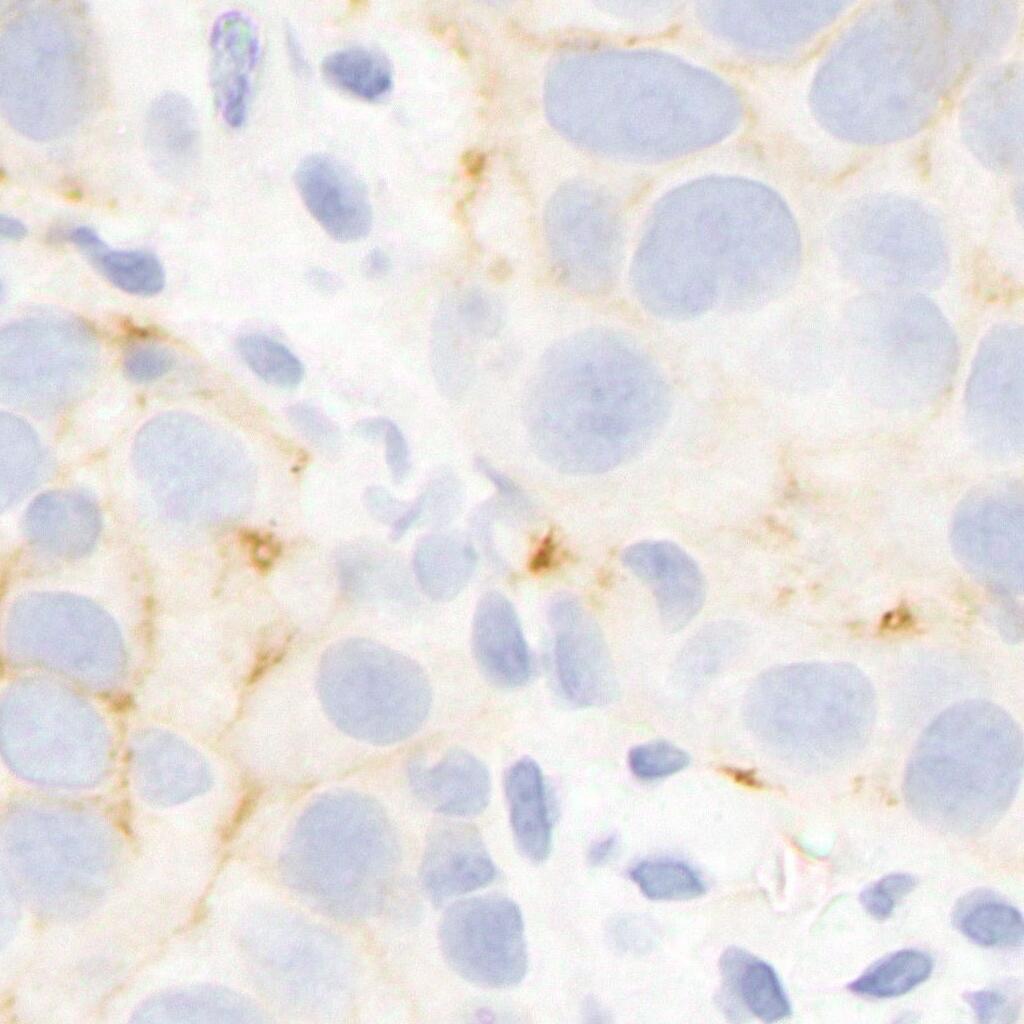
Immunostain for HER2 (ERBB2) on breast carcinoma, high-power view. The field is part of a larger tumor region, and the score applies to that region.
Region's HER2 IHC score: 1+ (negative).